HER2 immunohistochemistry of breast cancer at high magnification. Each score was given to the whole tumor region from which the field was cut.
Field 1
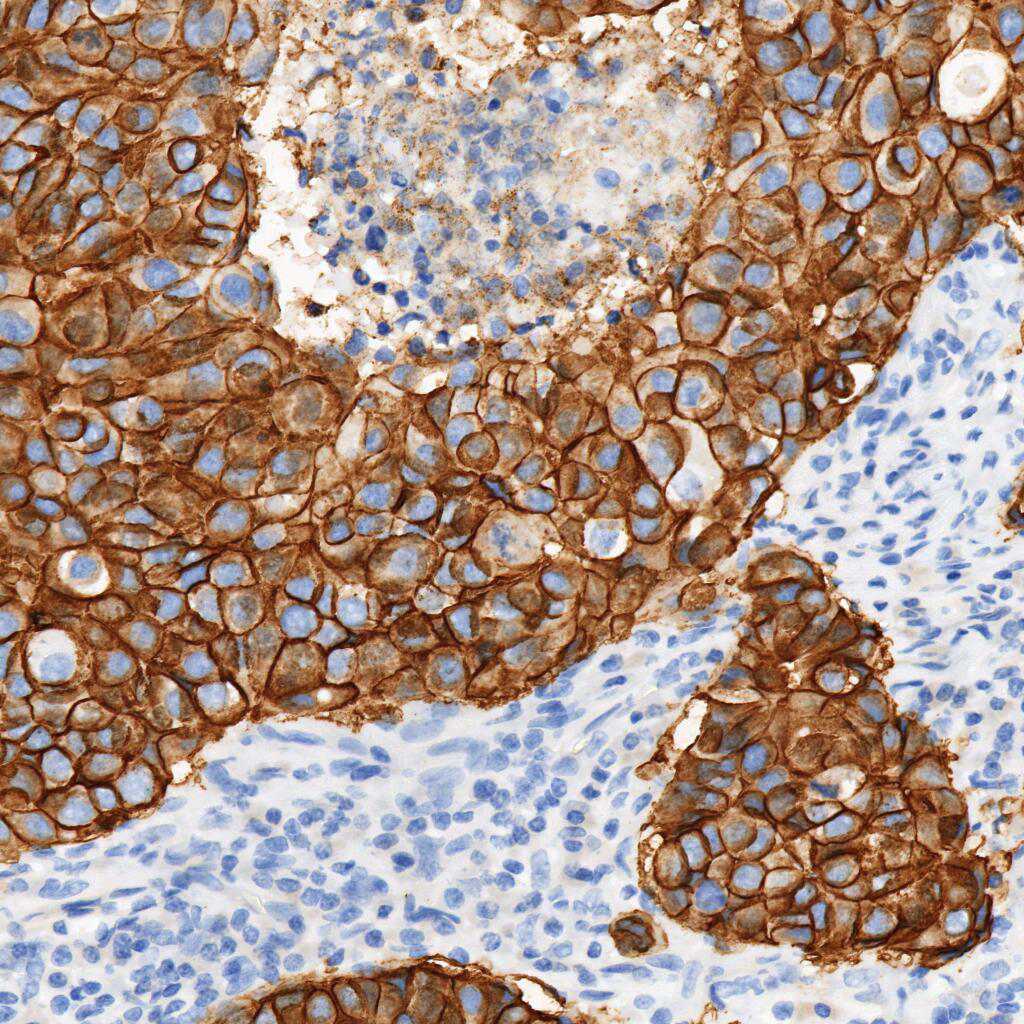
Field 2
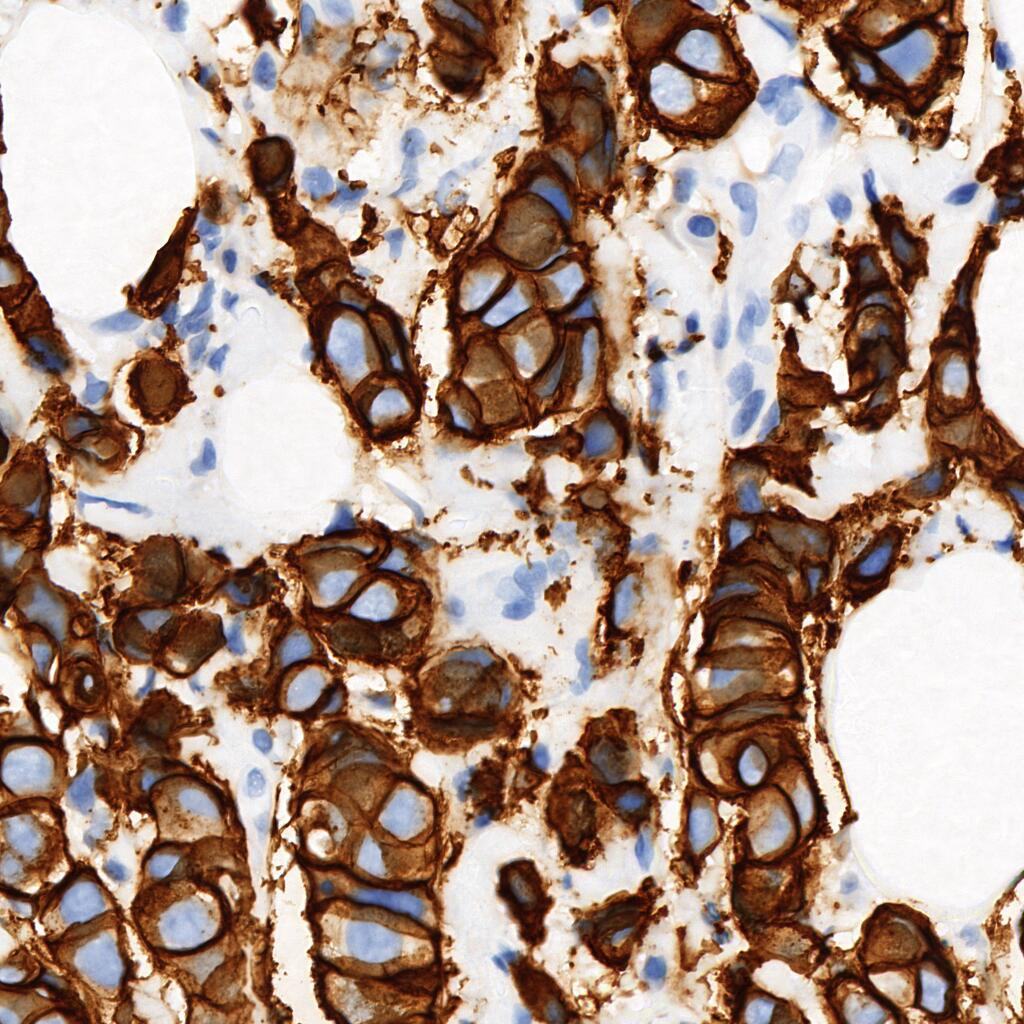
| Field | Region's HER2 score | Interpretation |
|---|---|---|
| 1 | 3+ | positive |
| 2 | 3+ | positive |